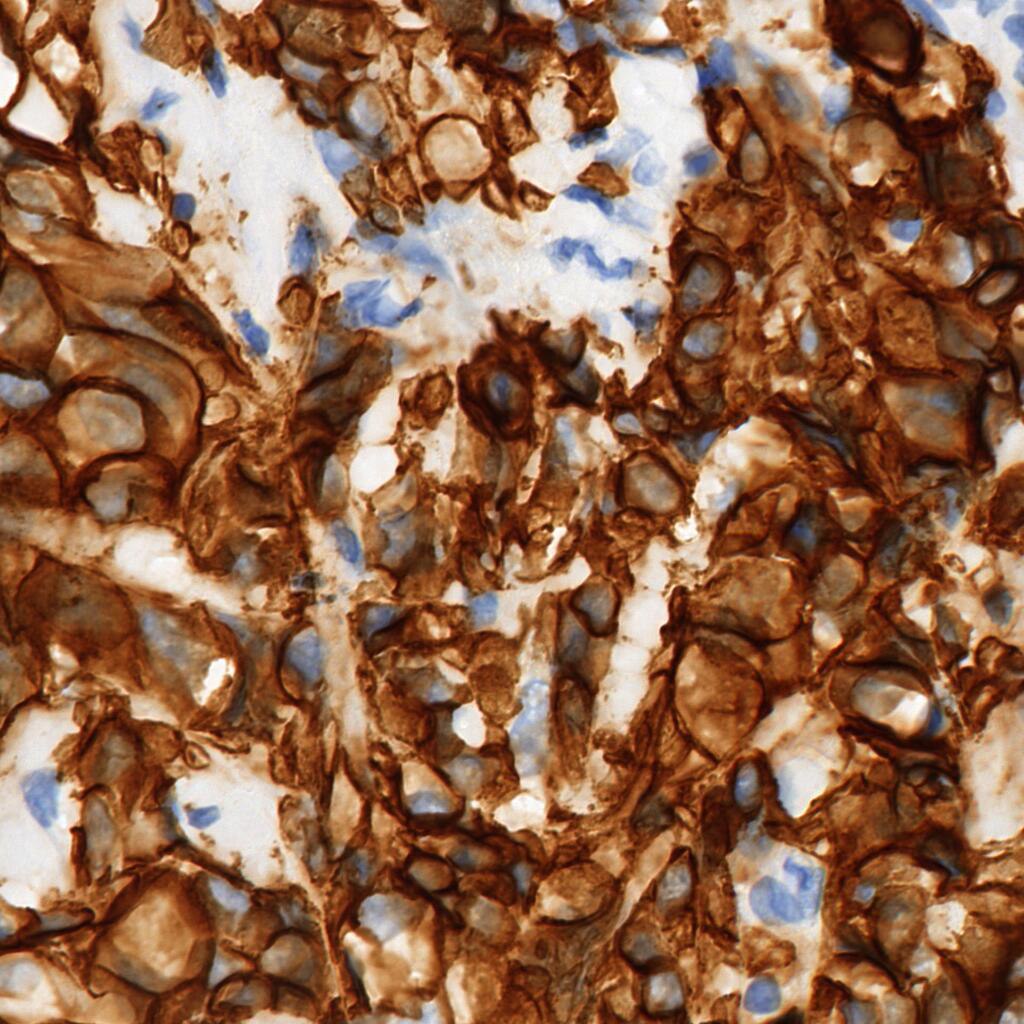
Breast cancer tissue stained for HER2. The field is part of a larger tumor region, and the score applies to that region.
HER2 score of the region: 3+
Interpretation: positive